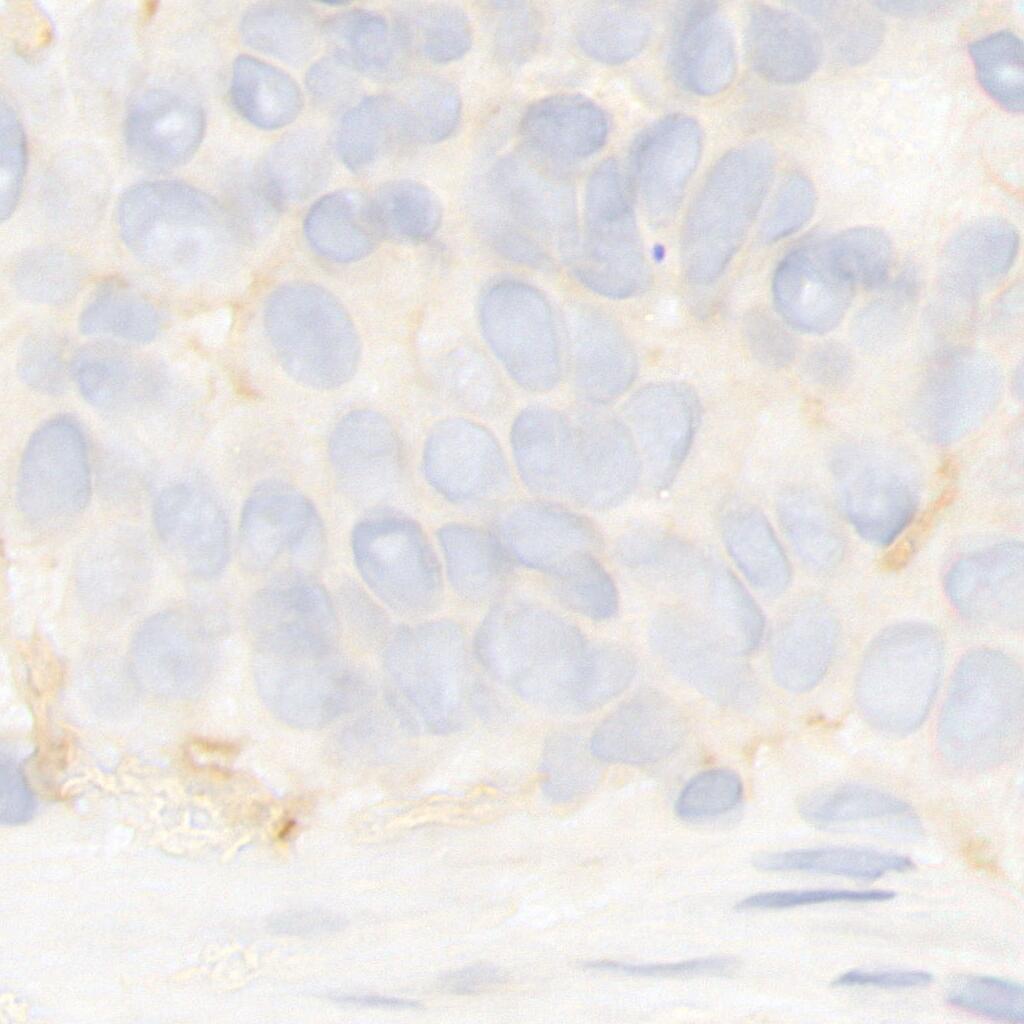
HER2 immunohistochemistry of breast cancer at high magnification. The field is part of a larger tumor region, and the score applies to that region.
The region is negative for HER2 by immunohistochemistry (score 0).